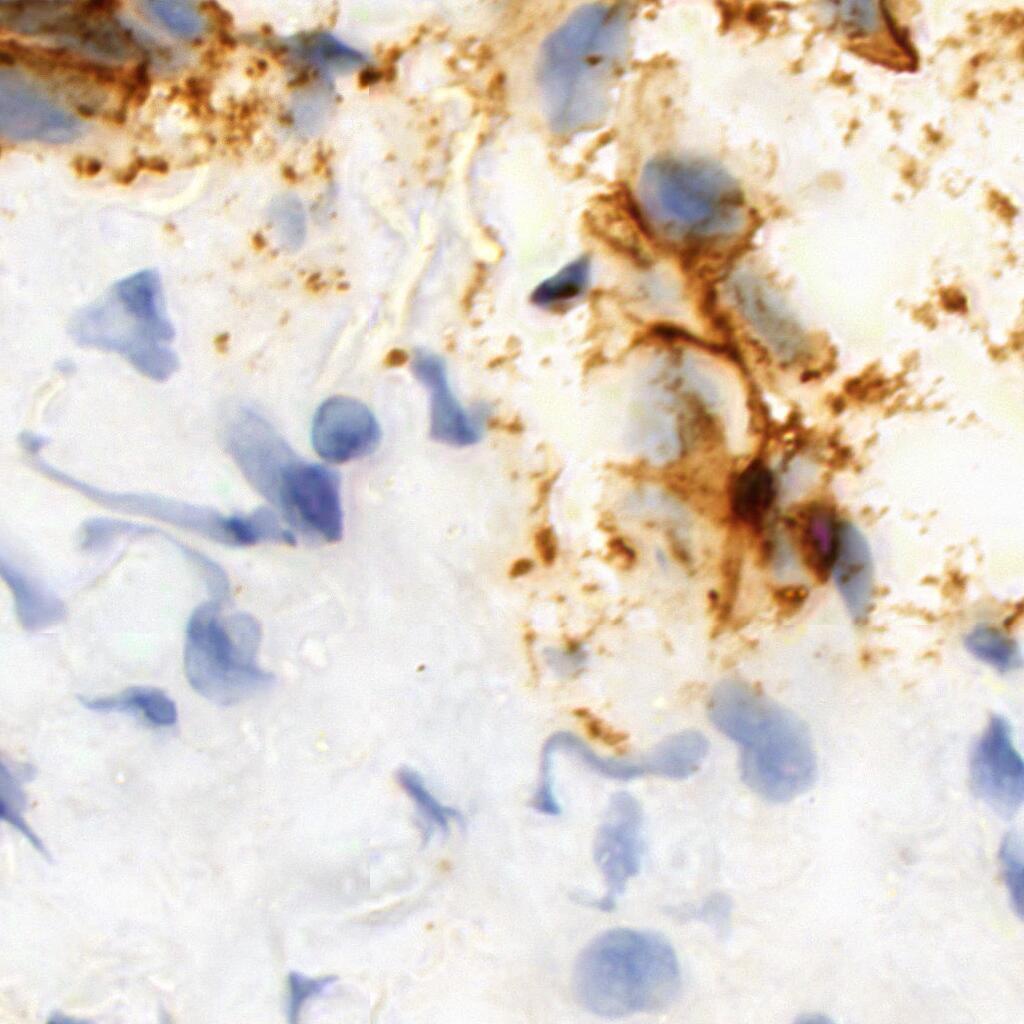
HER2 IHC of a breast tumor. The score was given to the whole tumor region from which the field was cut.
The region is negative for HER2 by immunohistochemistry (score 1+).